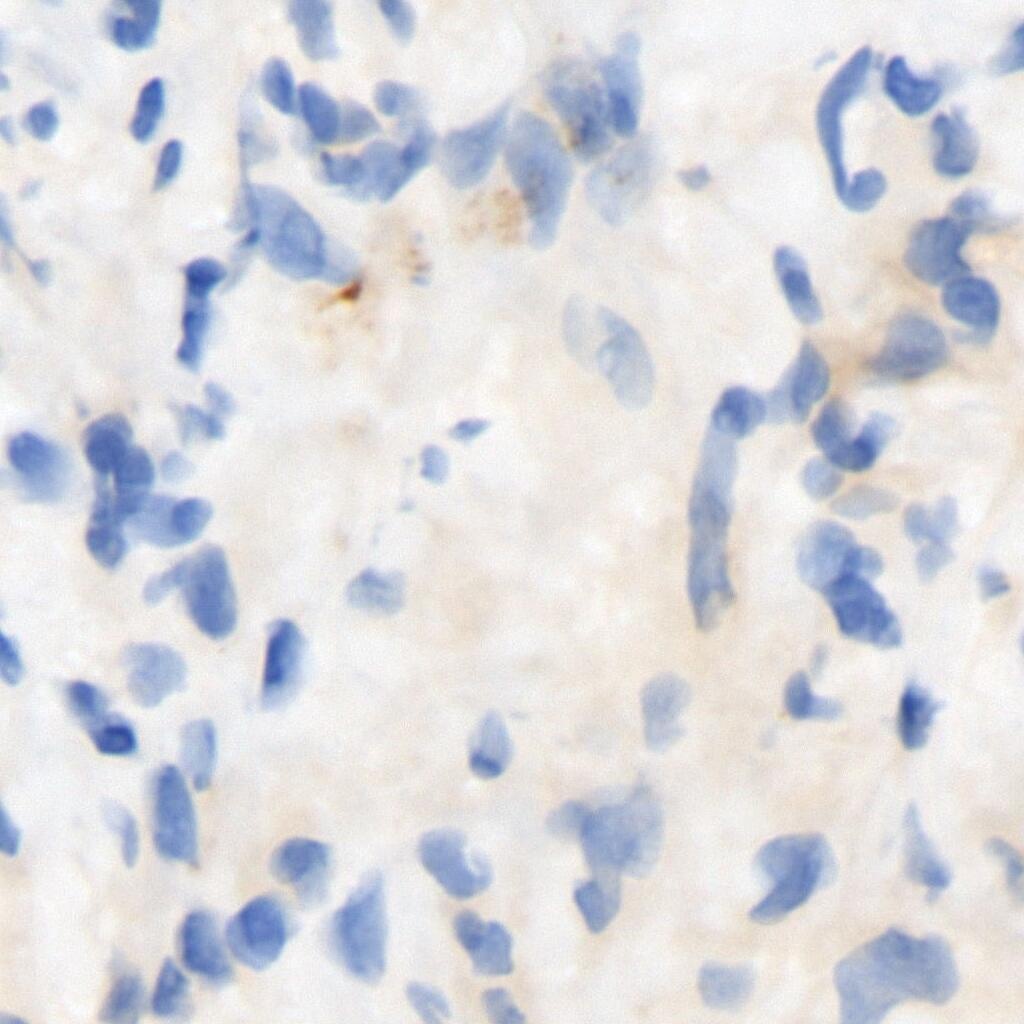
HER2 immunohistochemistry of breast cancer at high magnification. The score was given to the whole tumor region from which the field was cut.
HER2 score of the region: 0, negative.